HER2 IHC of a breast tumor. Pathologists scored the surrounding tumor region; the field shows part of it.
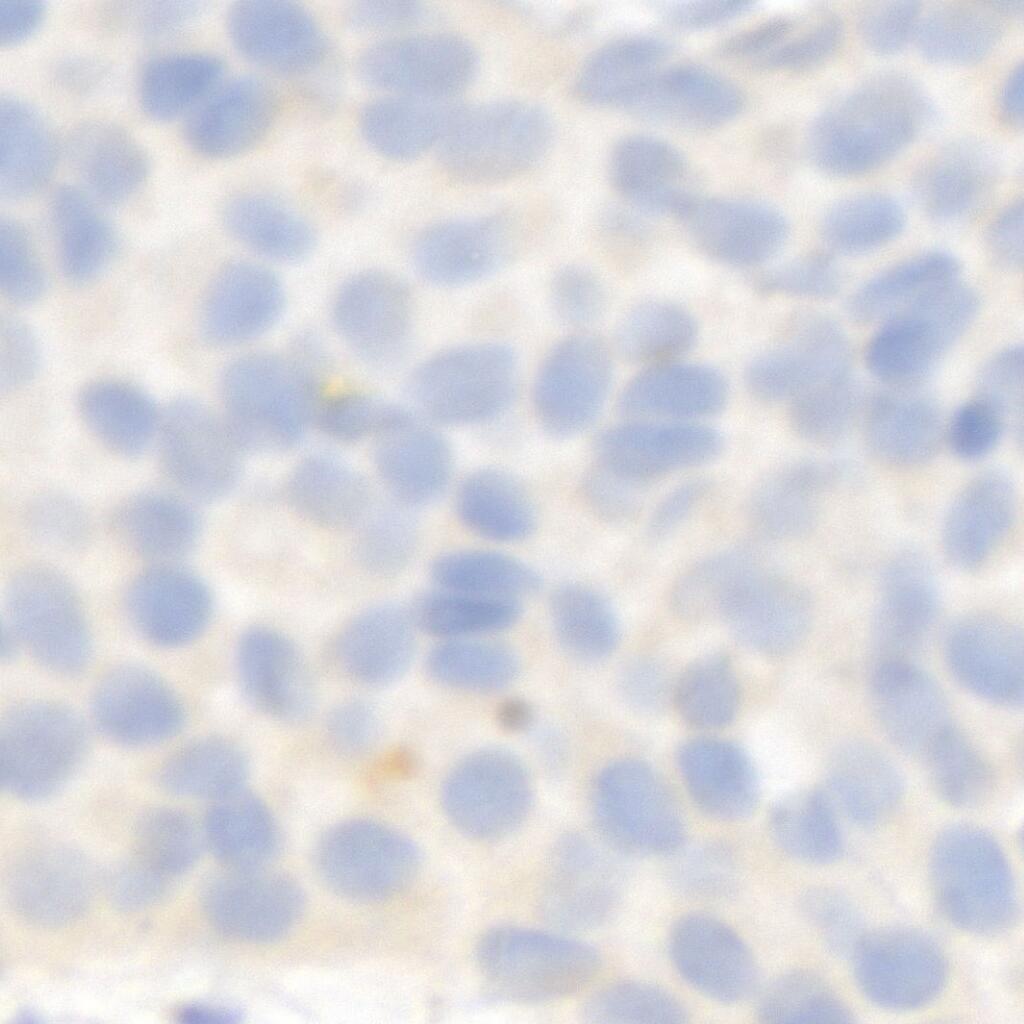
The region is negative for HER2 by immunohistochemistry (score 0).